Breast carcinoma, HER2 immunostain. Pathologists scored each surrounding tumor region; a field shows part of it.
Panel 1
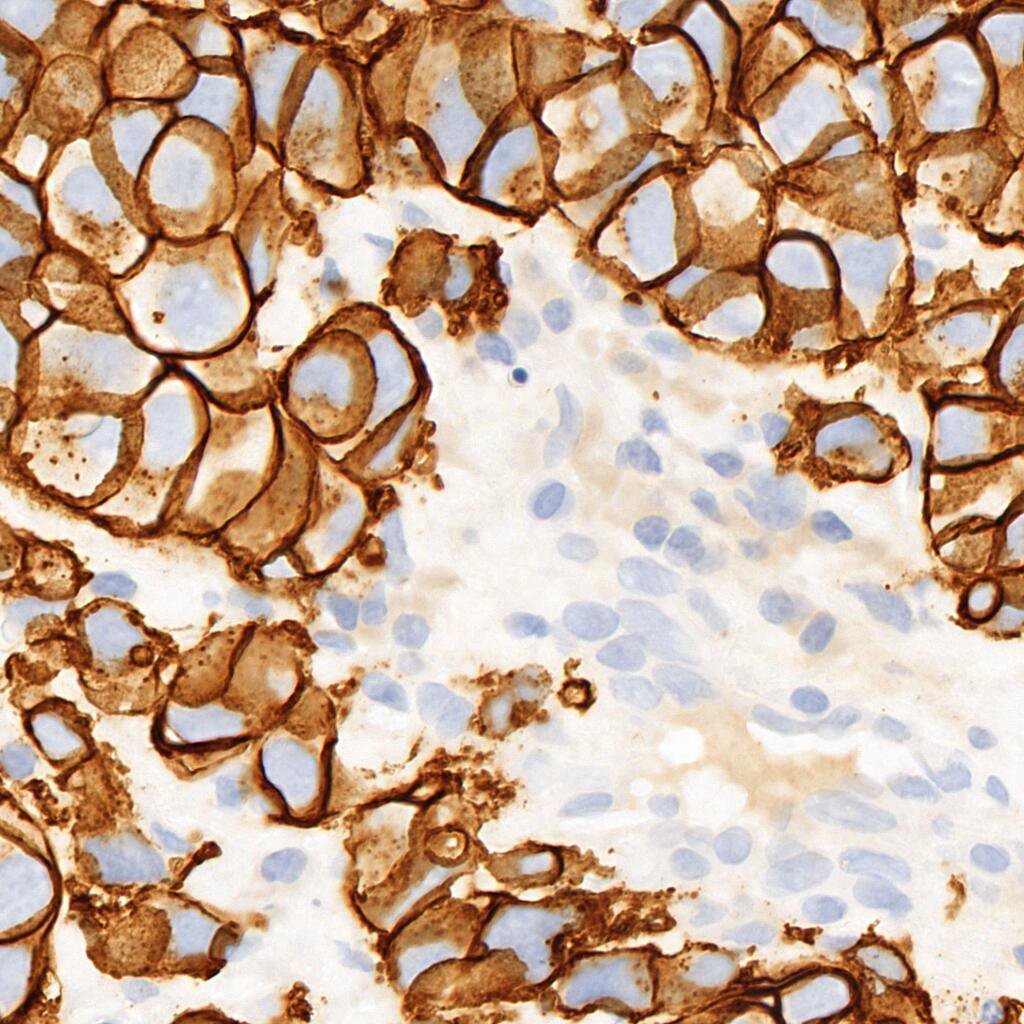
IHC score of the tumor region: 3+
Interpretation: positive
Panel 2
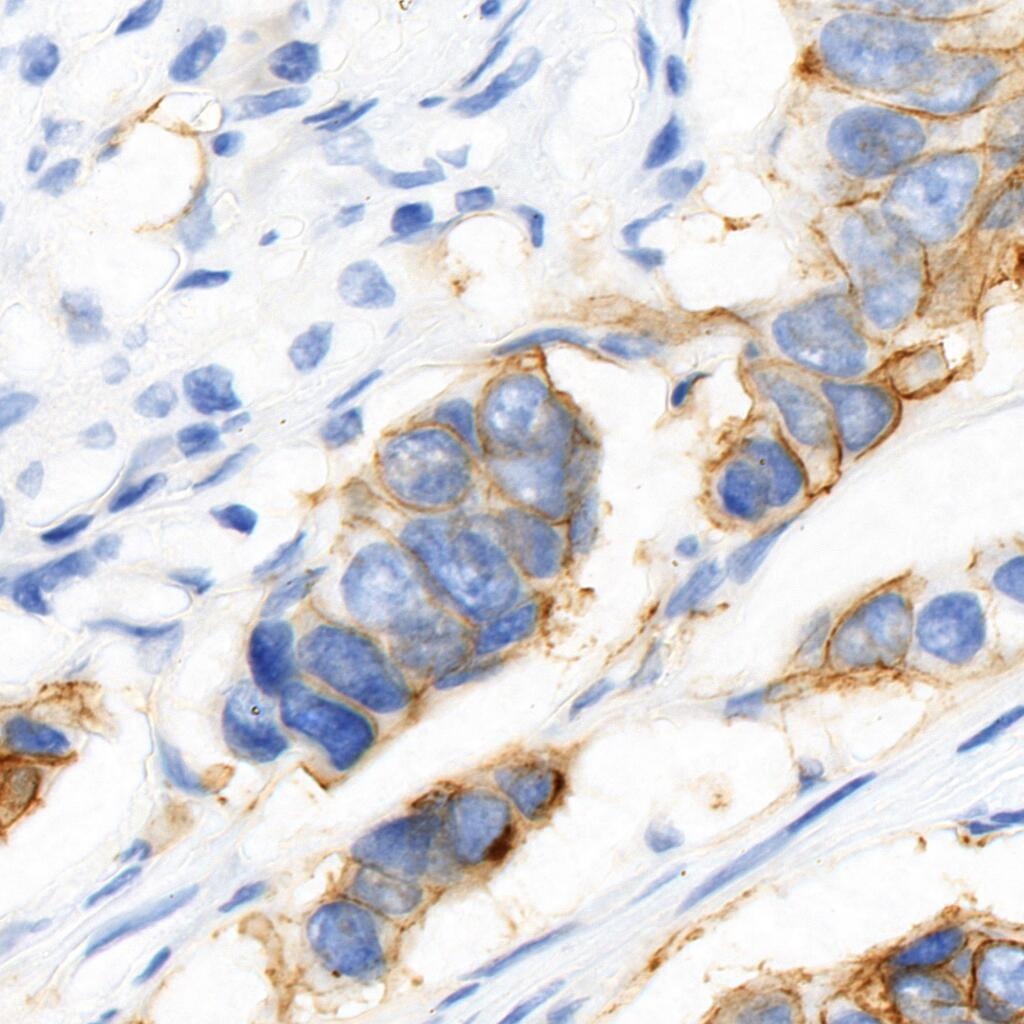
IHC score of the tumor region: 2+
Interpretation: equivocal